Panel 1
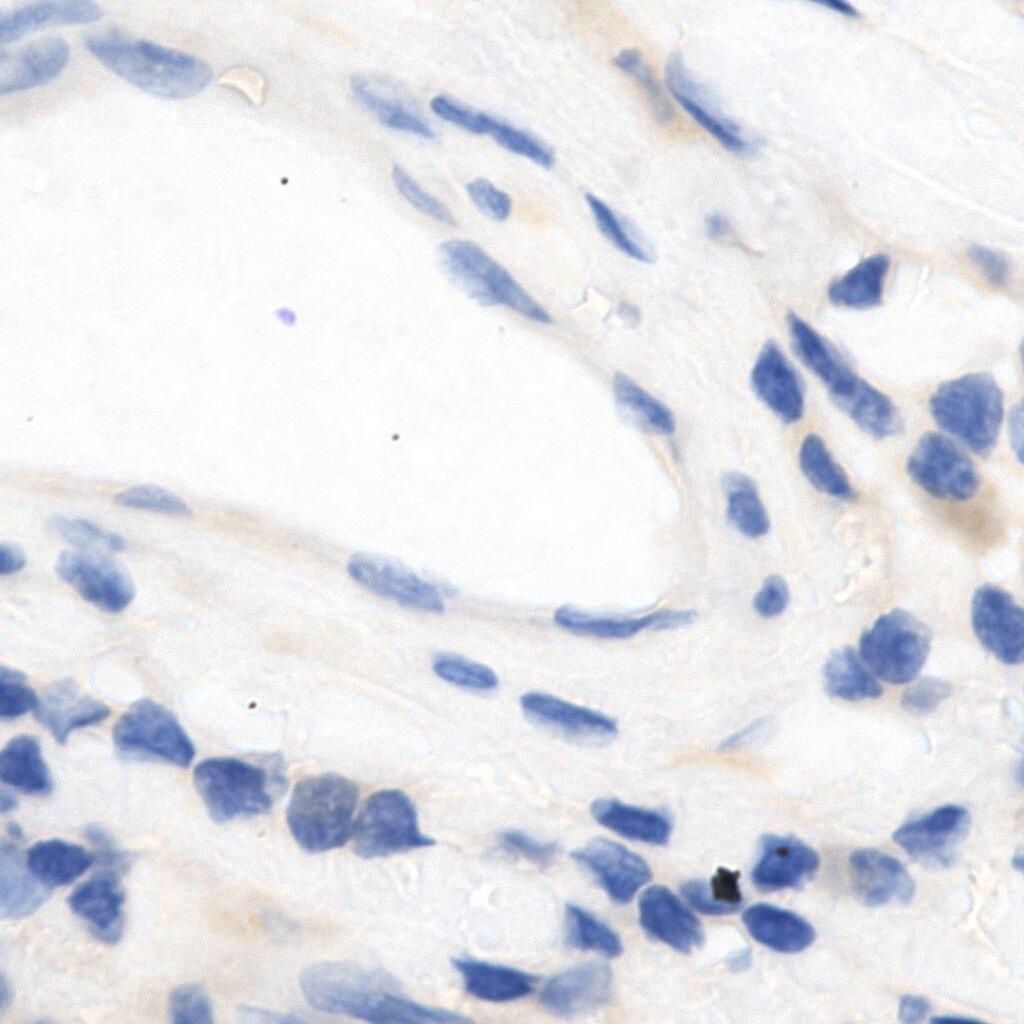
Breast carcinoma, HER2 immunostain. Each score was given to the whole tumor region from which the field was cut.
The region scores 0, which is negative.
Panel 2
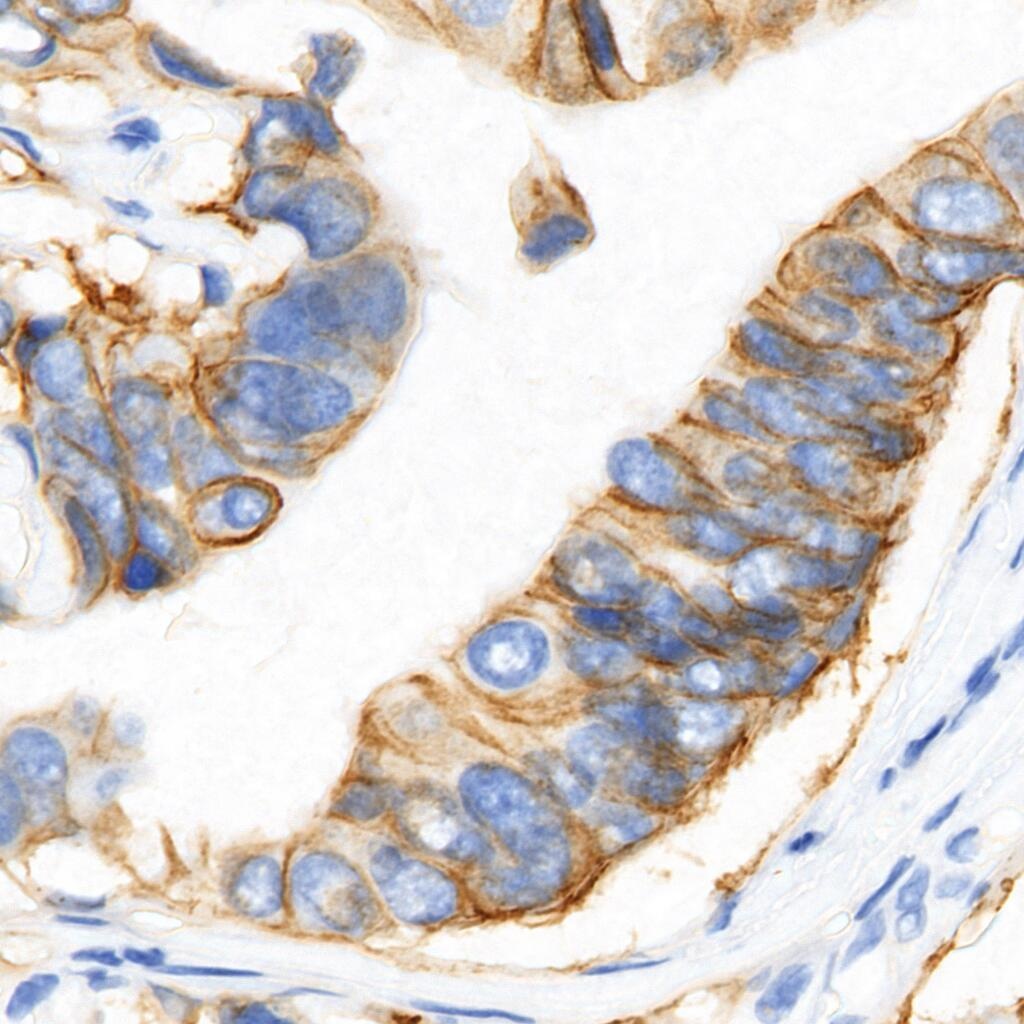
HER2 score of the region: 2+, equivocal.
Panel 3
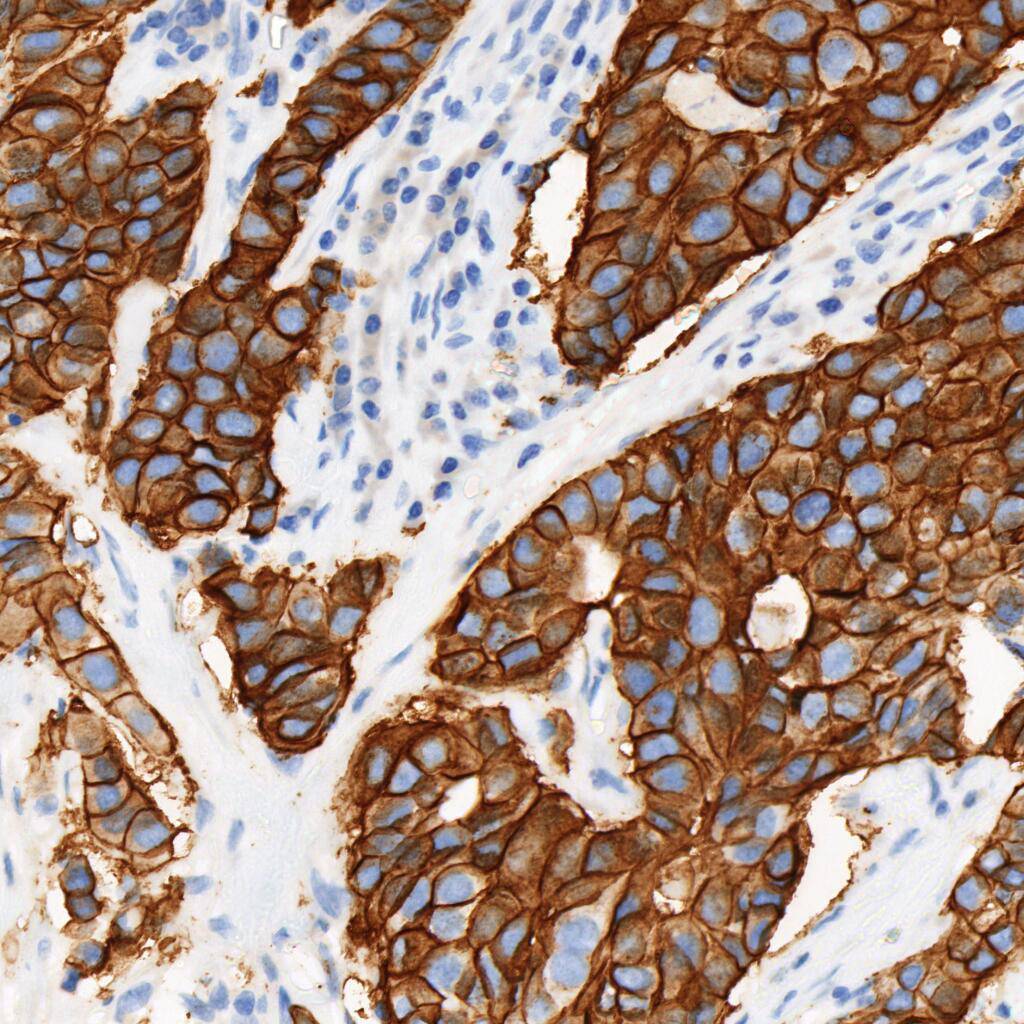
The region scores 3+, a score defined as strong, complete circumferential membrane staining in more than 10% of tumor cells. The result is positive.
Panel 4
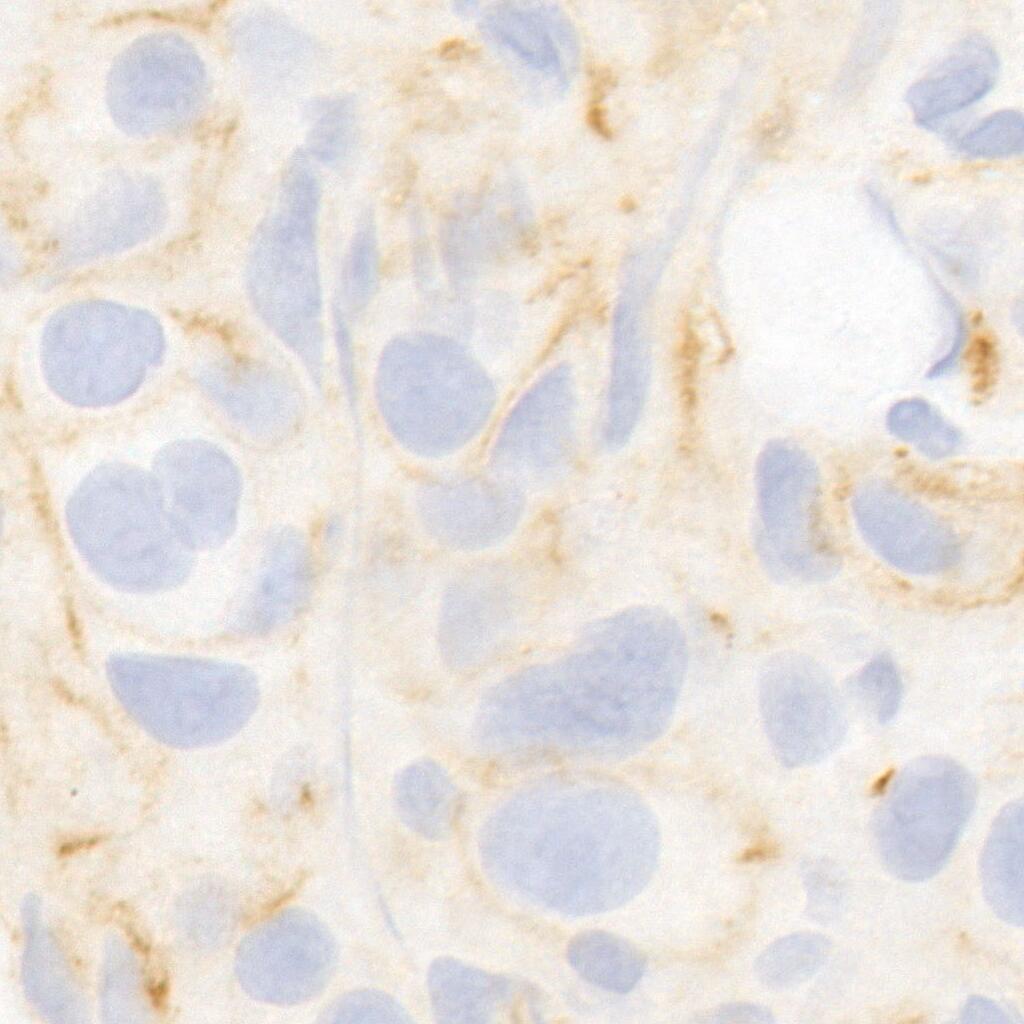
The region is negative for HER2 by immunohistochemistry (score 1+).